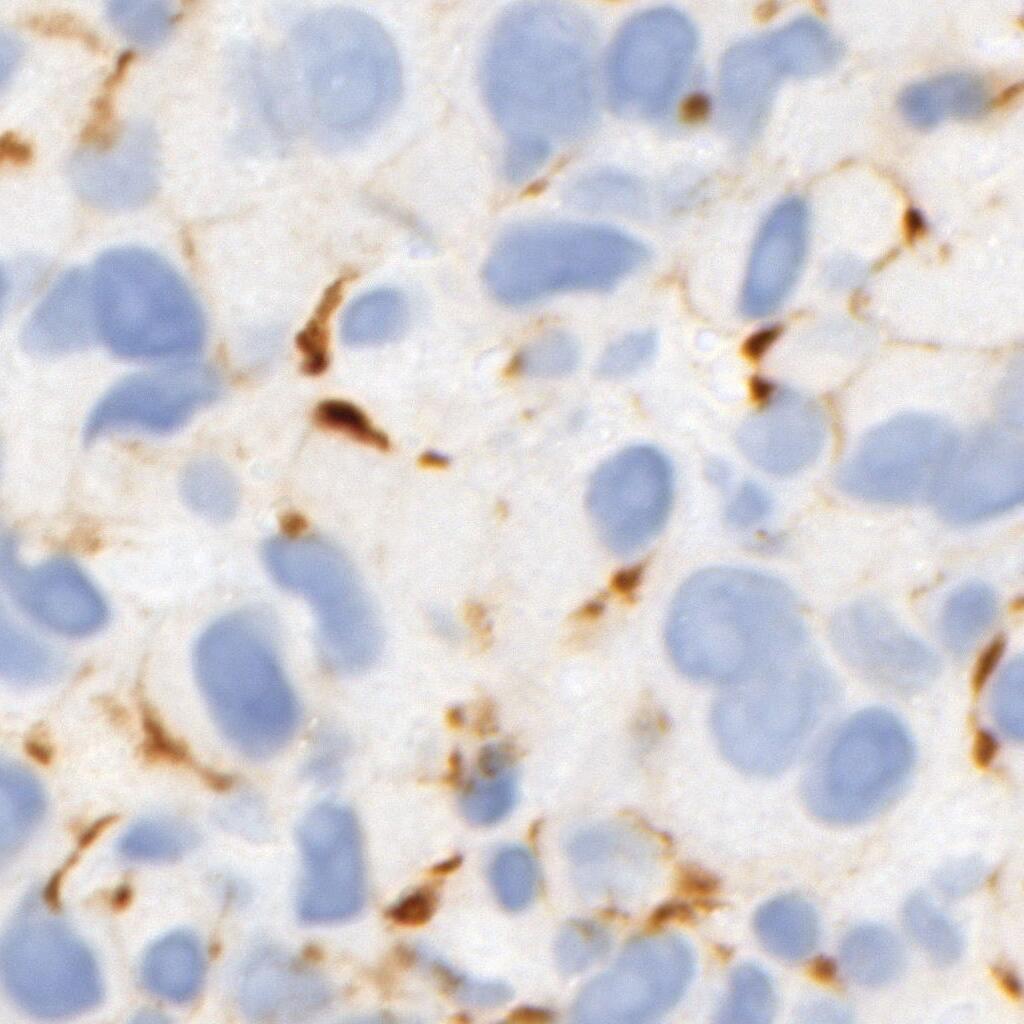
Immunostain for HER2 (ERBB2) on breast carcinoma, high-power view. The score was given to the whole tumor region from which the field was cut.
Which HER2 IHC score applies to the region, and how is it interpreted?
HER2 score of the region: 1+ (negative).